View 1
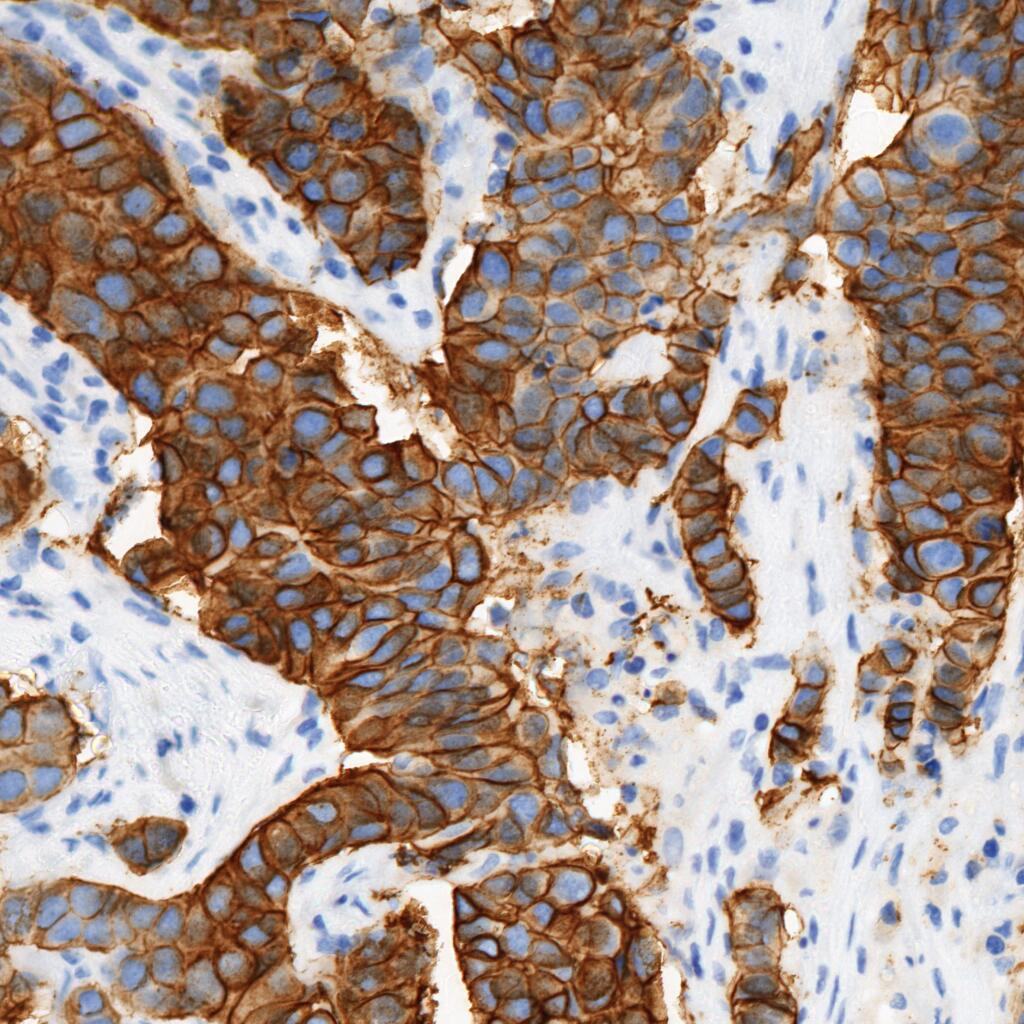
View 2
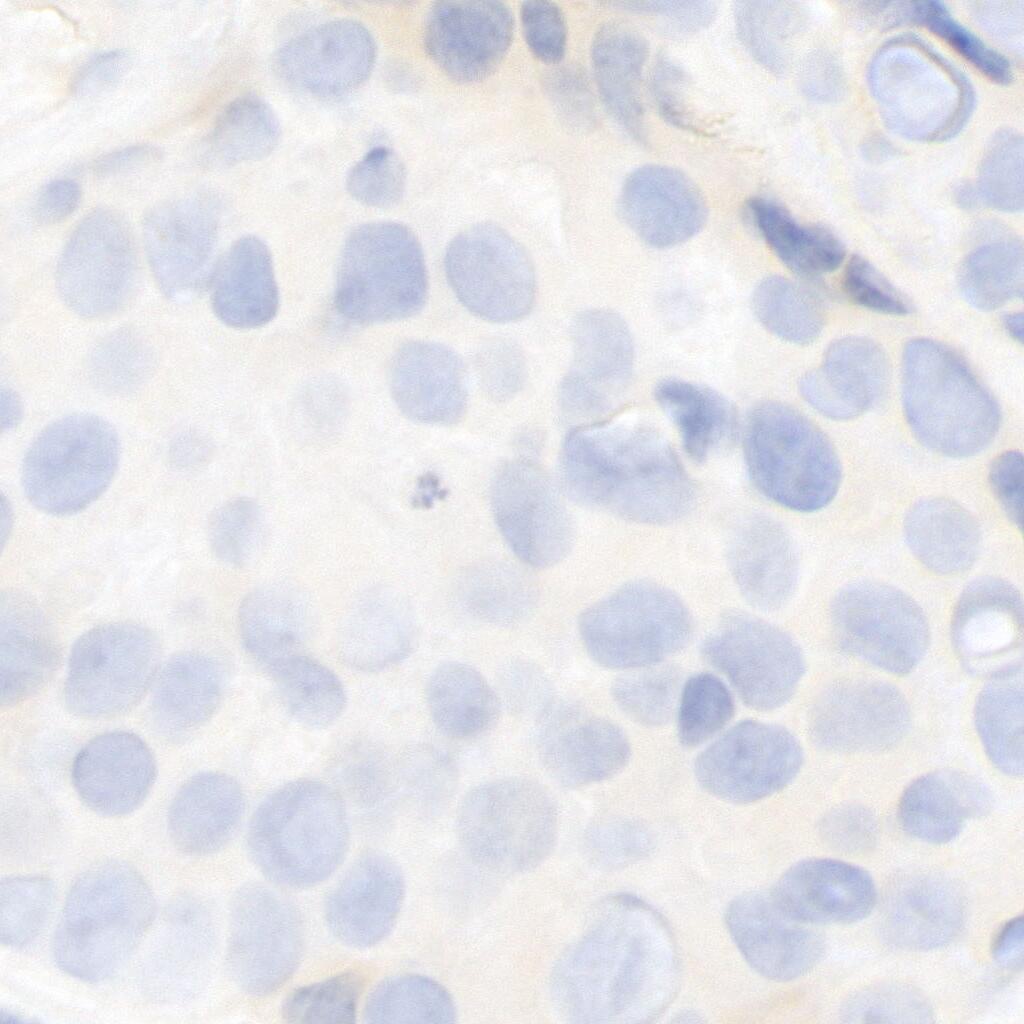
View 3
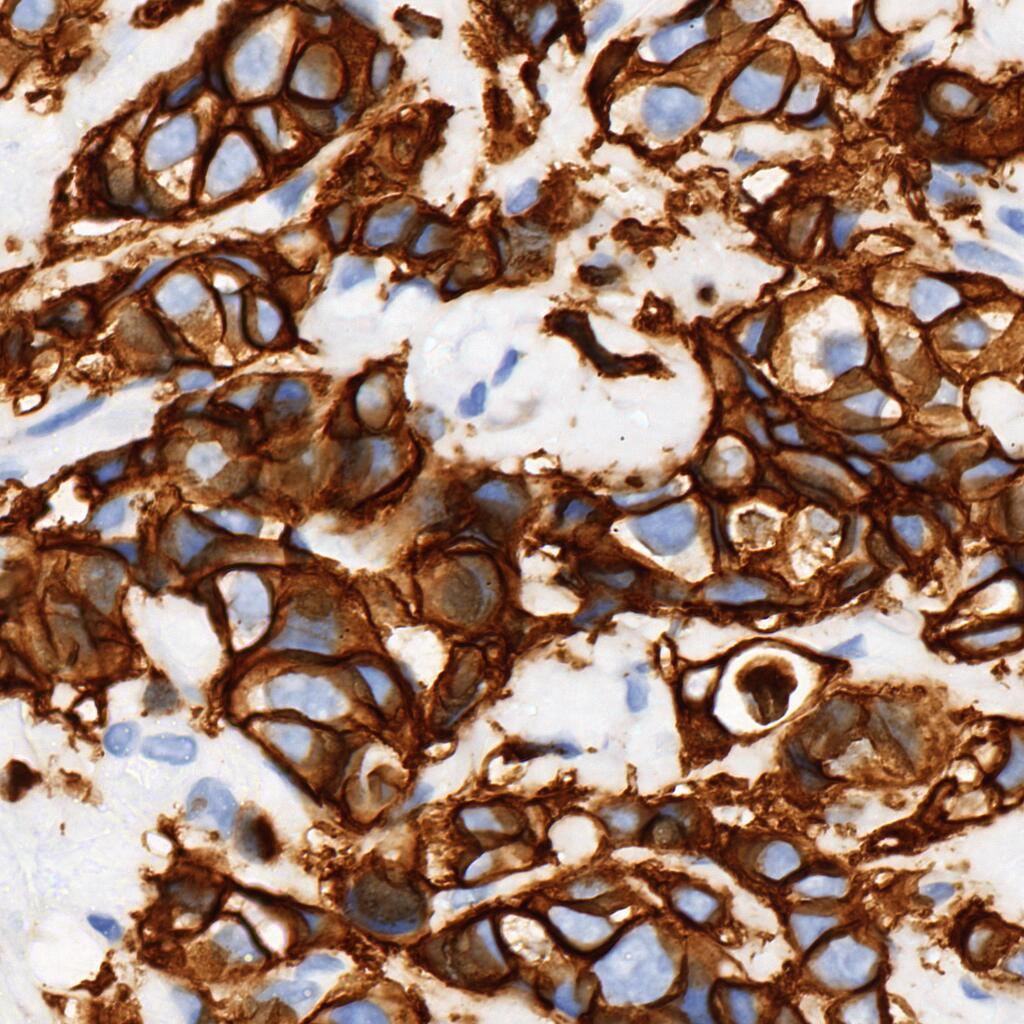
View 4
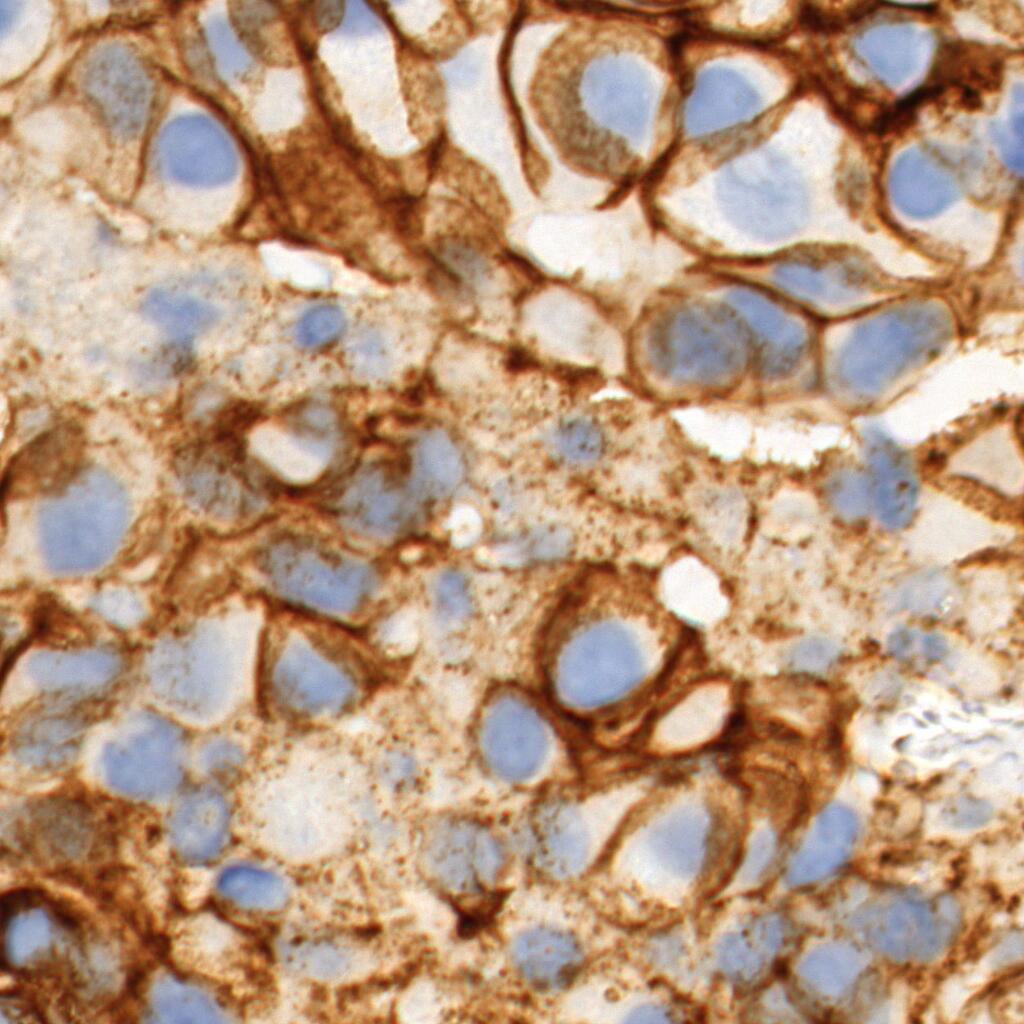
HER2 immunohistochemistry of breast cancer at high magnification.
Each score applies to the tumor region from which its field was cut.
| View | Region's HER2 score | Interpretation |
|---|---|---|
| 1 | 3+ | positive |
| 2 | 0 | negative |
| 3 | 3+ | positive |
| 4 | 3+ | positive |